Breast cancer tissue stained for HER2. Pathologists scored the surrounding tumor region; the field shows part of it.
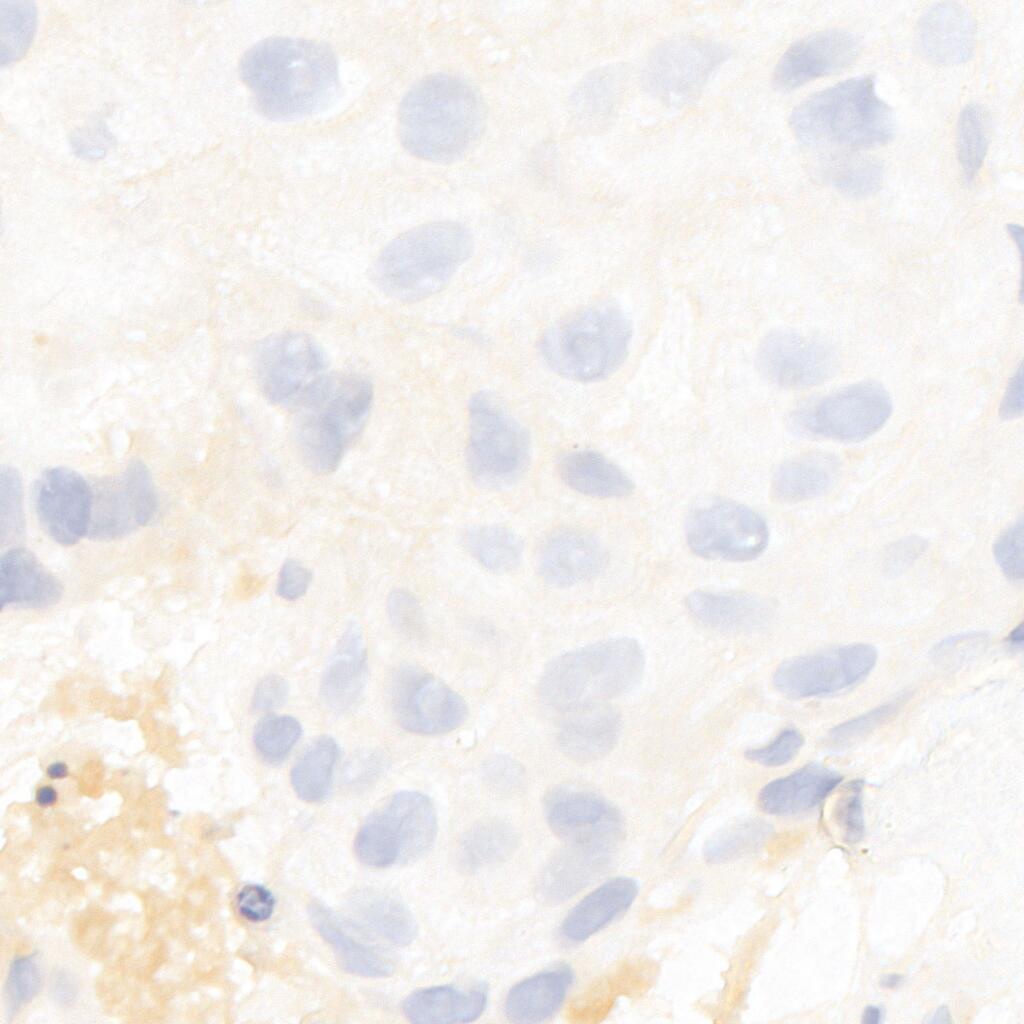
The region scores 0, which is negative.